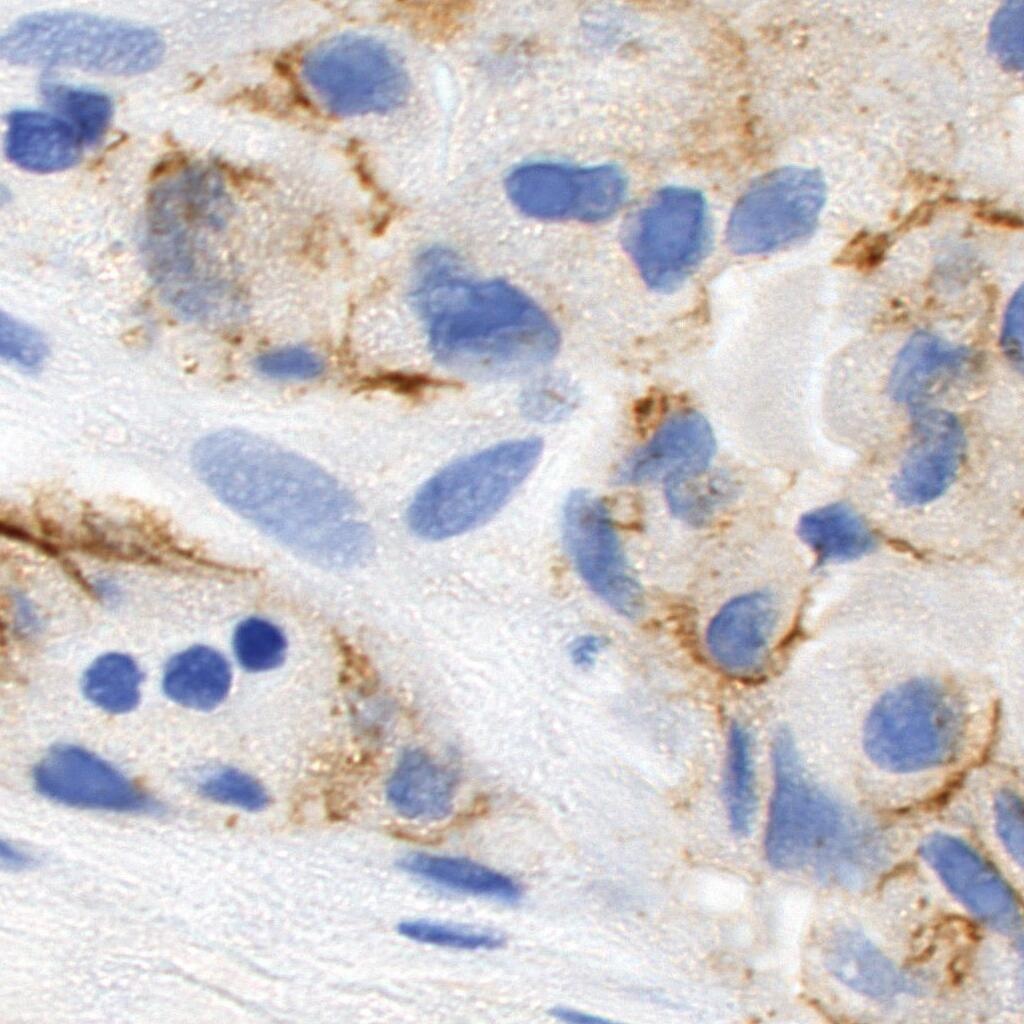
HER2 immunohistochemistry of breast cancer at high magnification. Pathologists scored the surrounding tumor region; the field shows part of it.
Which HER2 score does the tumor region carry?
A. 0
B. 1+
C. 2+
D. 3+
C. 2+